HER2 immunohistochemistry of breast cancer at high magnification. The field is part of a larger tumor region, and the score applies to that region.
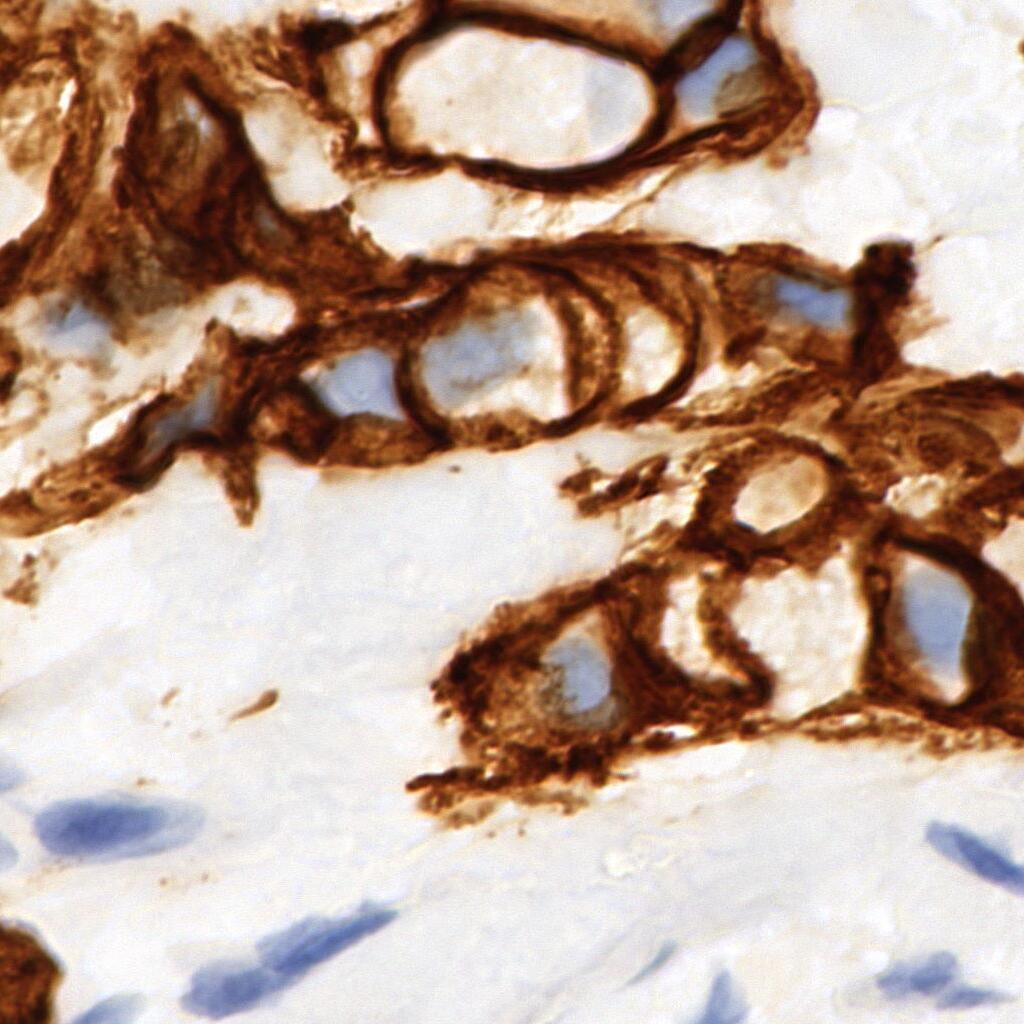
The region is positive for HER2 by immunohistochemistry (score 3+). A patient's HER2 score is read over the whole tumor, not one field.